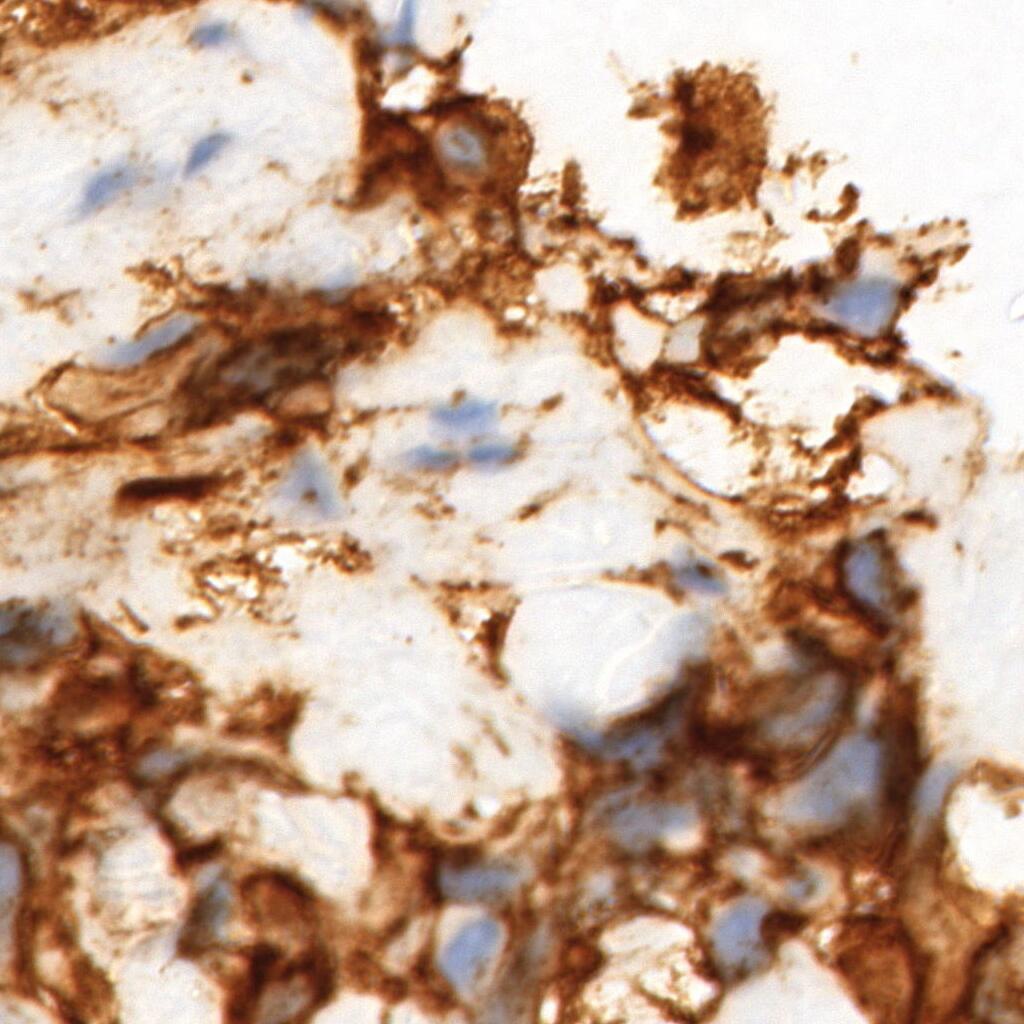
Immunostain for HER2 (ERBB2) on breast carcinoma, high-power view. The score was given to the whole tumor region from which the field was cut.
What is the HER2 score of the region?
The region scores 3+, a score defined as strong, complete circumferential membrane staining in more than 10% of tumor cells. The result is positive.